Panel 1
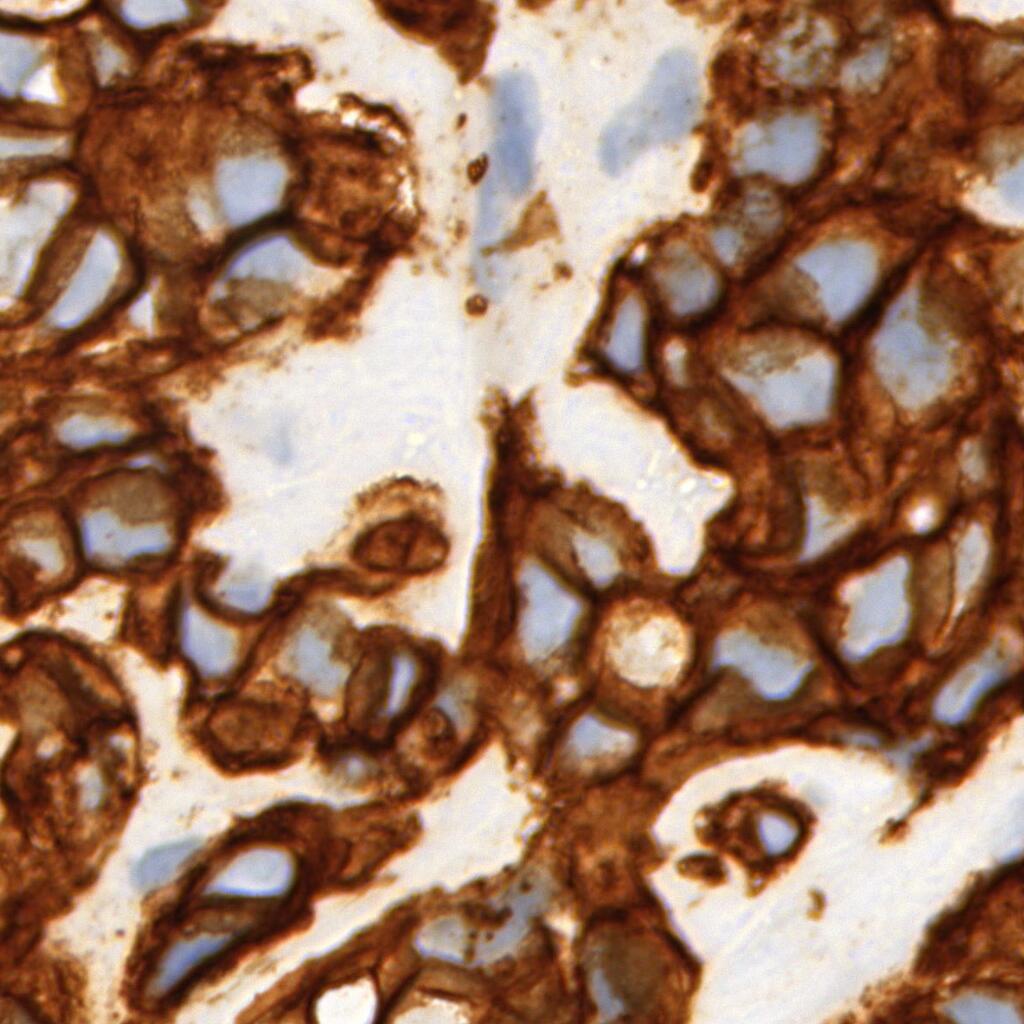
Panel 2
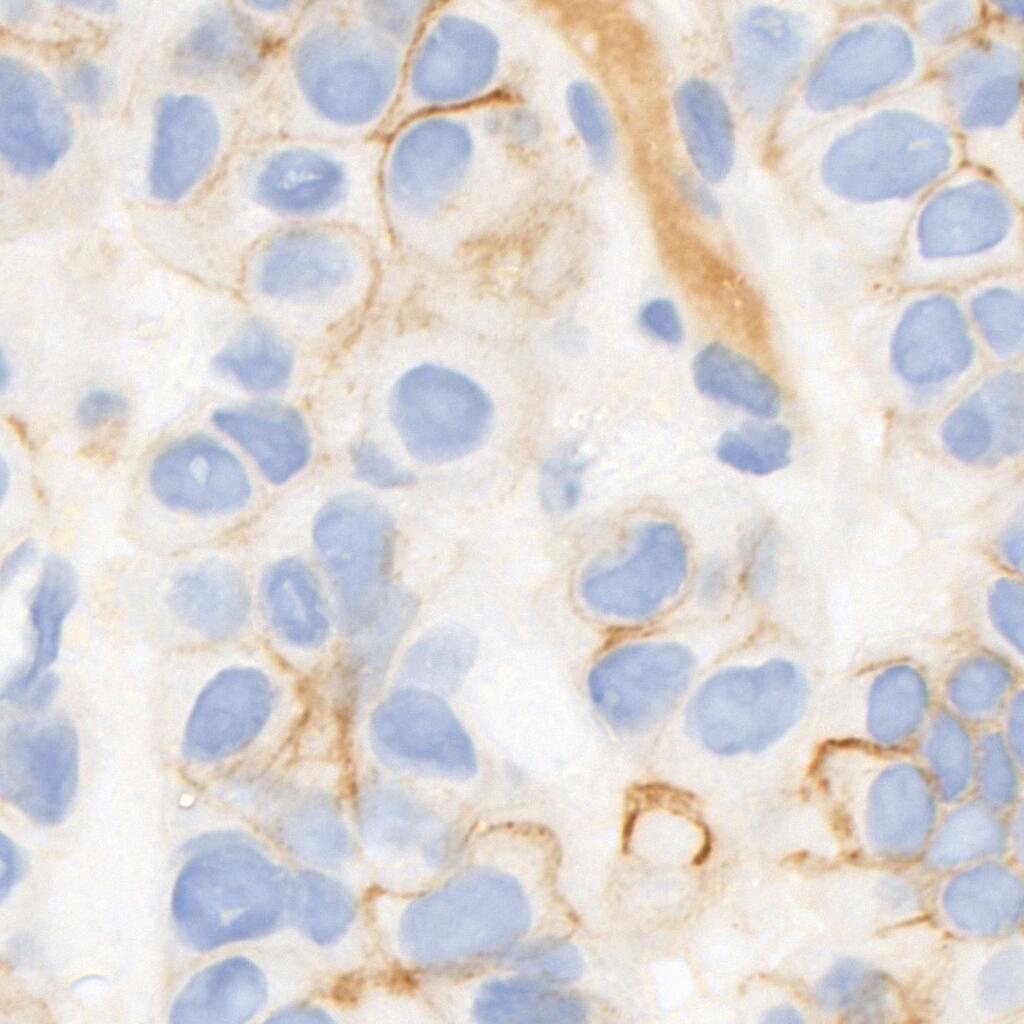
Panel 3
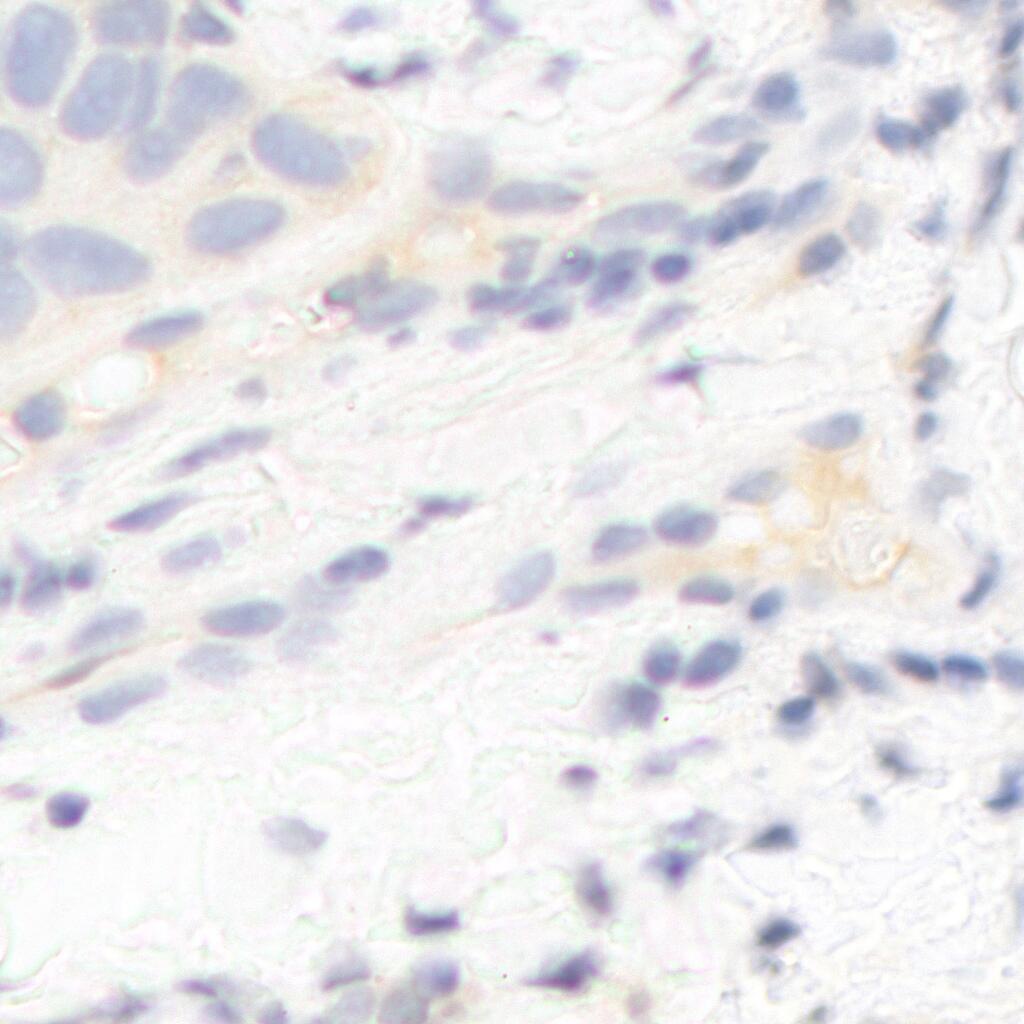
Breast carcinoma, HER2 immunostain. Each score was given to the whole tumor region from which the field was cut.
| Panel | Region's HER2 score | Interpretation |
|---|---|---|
| 1 | 3+ | positive |
| 2 | 1+ | negative |
| 3 | 0 | negative |